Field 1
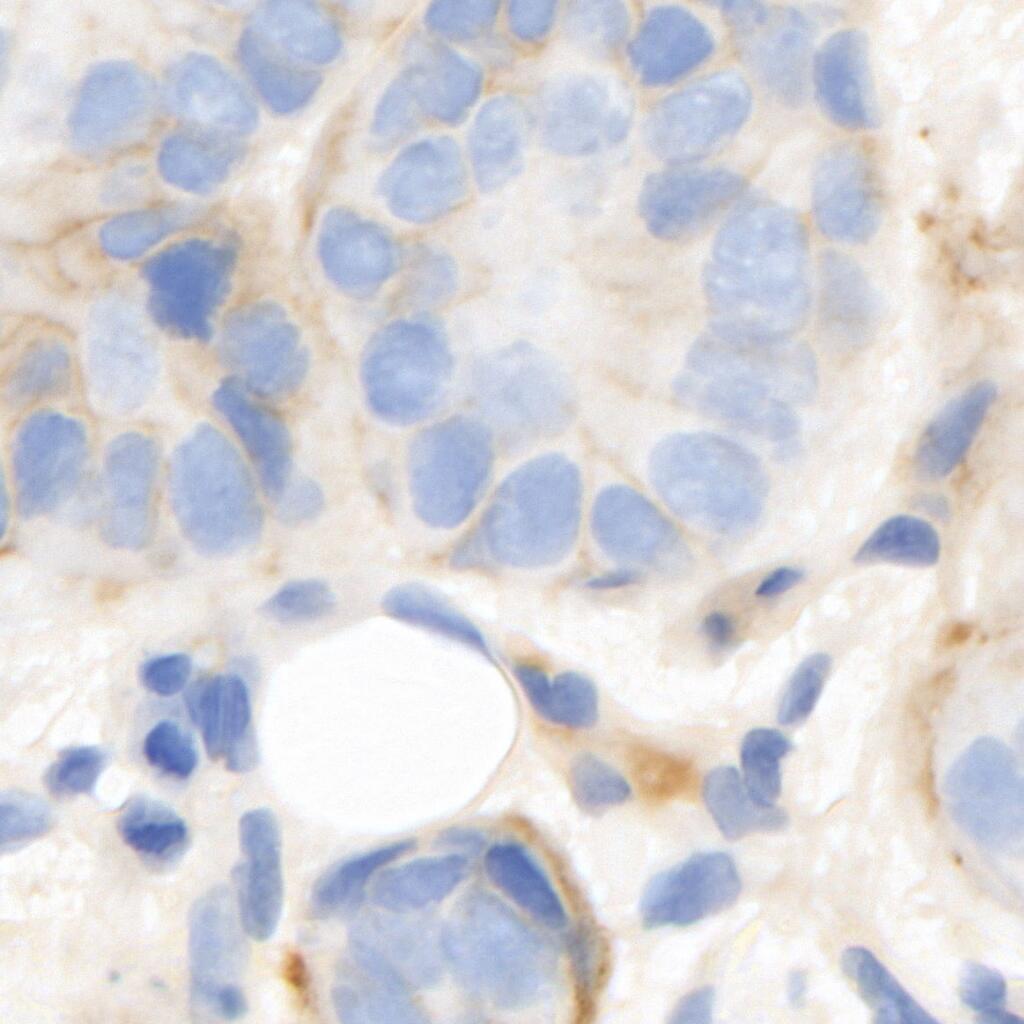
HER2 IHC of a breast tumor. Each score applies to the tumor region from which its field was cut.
HER2 score of the region: 1+, negative. This score means faint or weak, incomplete membrane staining.
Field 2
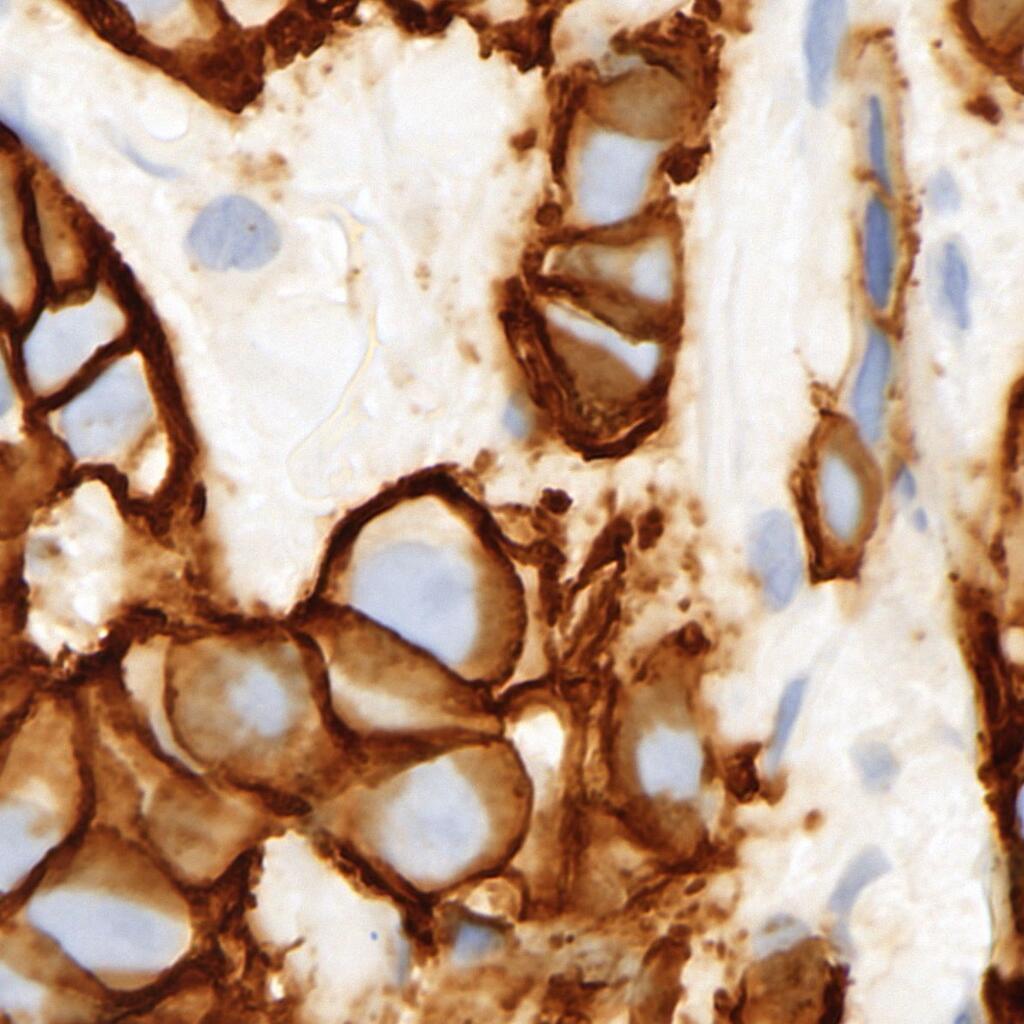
HER2 score of the region: 3+, positive. This score means strong, complete circumferential membrane staining in more than 10% of tumor cells.